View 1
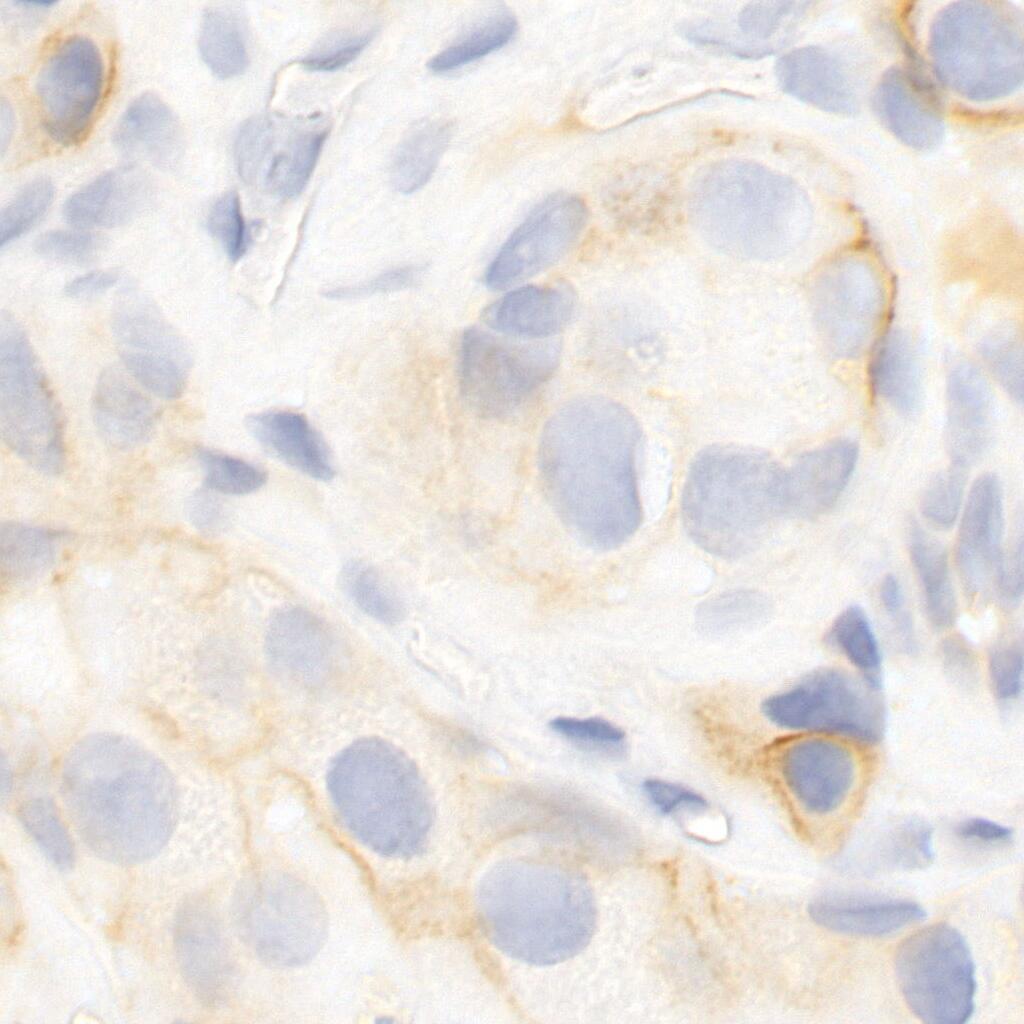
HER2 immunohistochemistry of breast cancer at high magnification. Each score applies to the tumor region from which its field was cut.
HER2 score of the region: 1+
Interpretation: negative
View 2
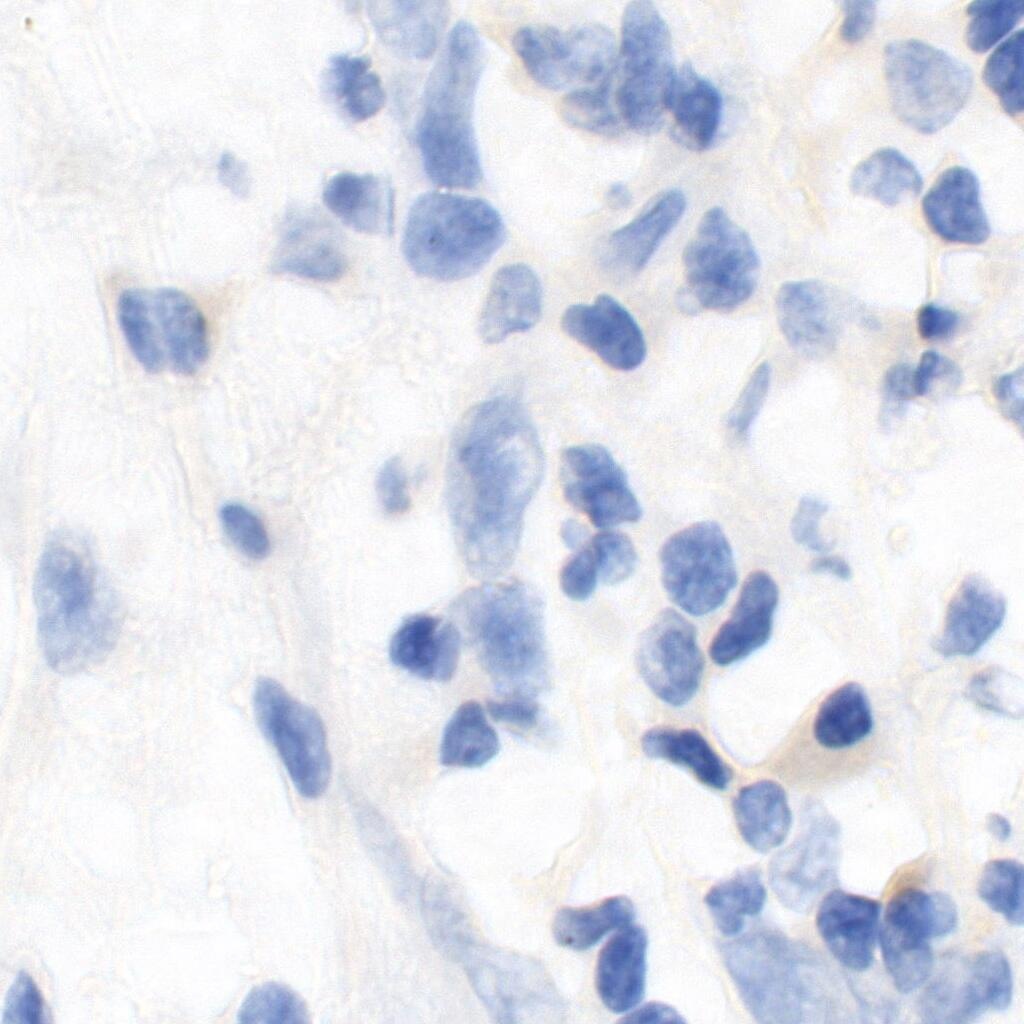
HER2 score of the region: 0
Interpretation: negative
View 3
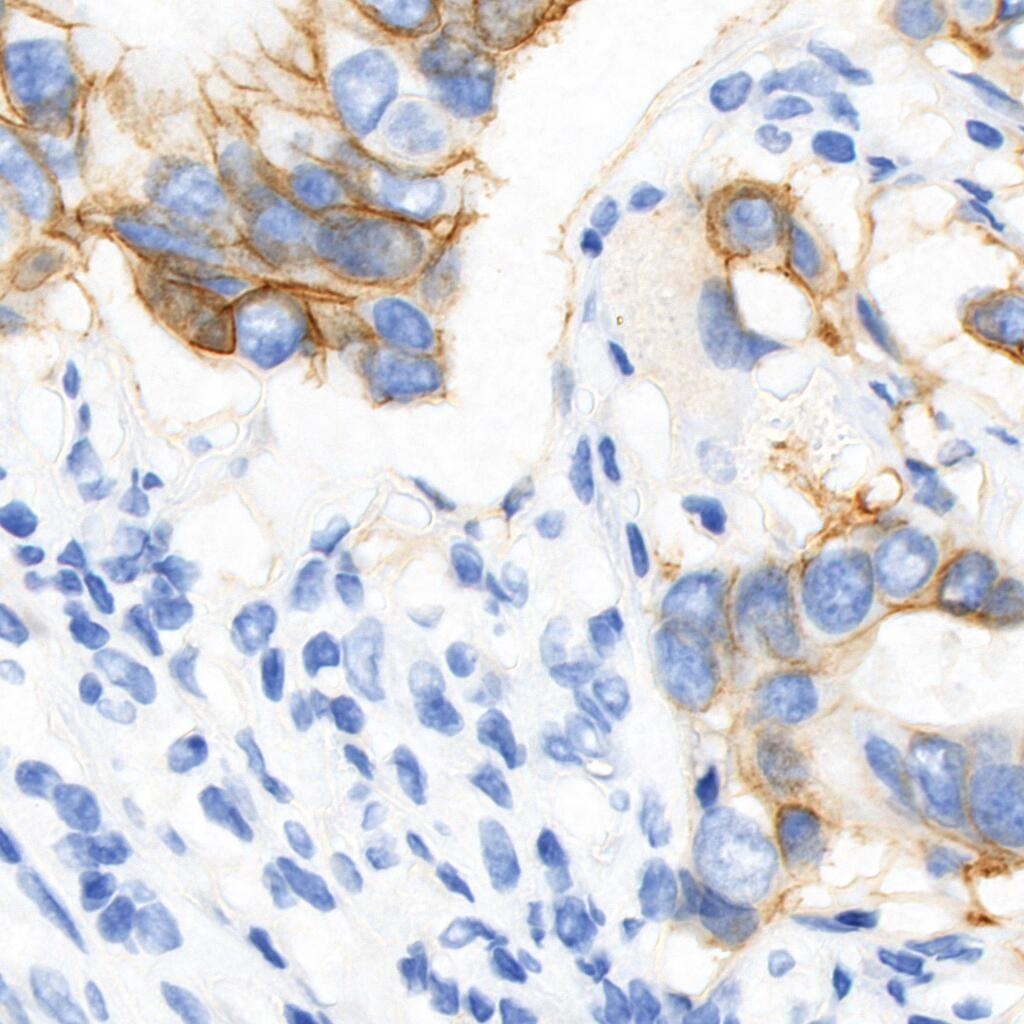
HER2 score of the region: 2+
Interpretation: equivocal